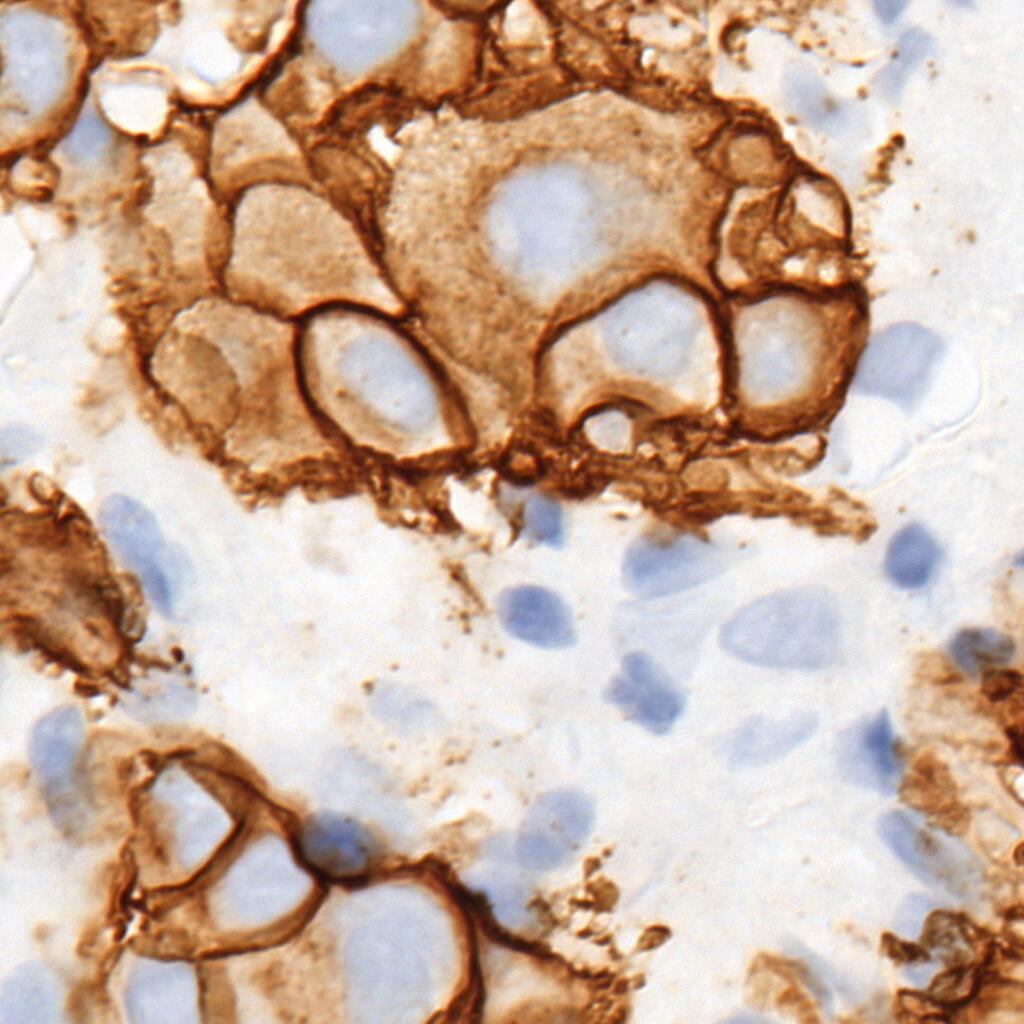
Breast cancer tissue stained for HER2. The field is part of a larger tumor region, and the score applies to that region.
IHC score of the tumor region: 3+
Interpretation: positive